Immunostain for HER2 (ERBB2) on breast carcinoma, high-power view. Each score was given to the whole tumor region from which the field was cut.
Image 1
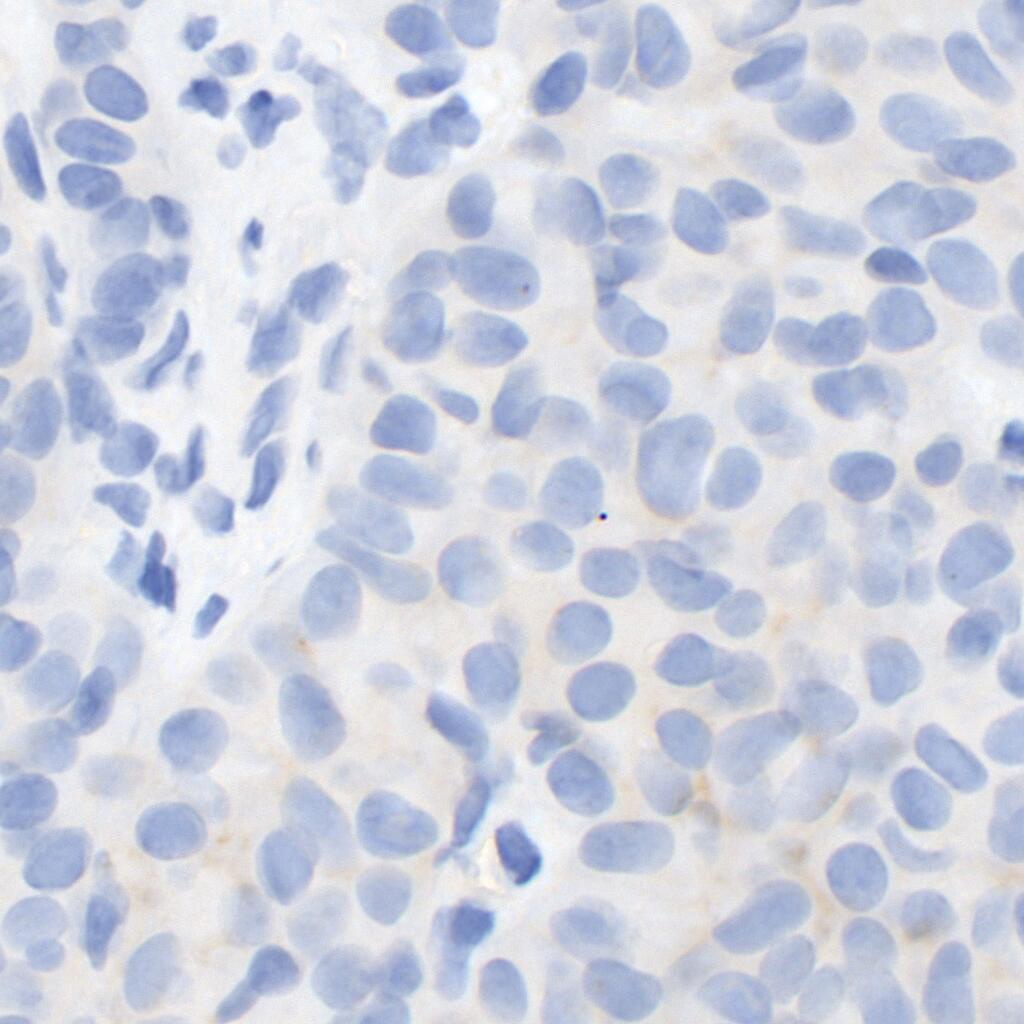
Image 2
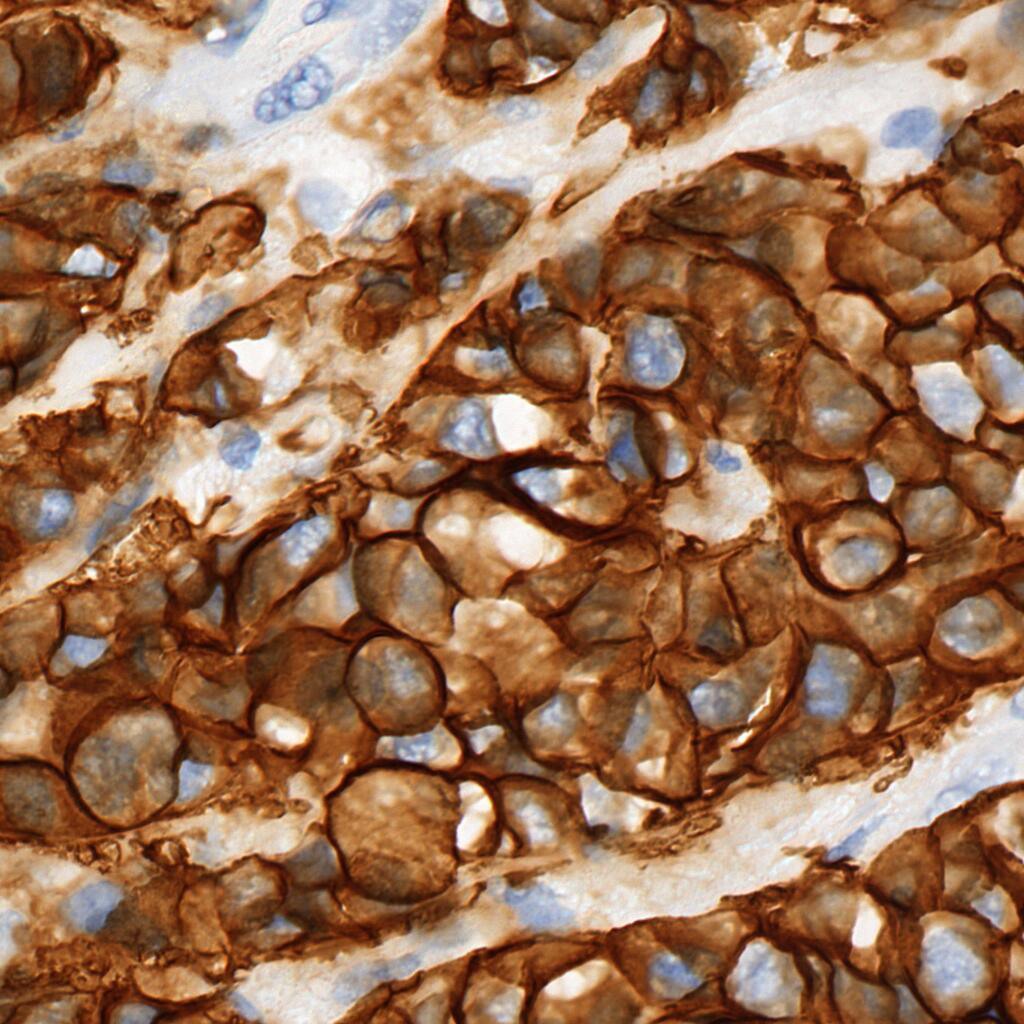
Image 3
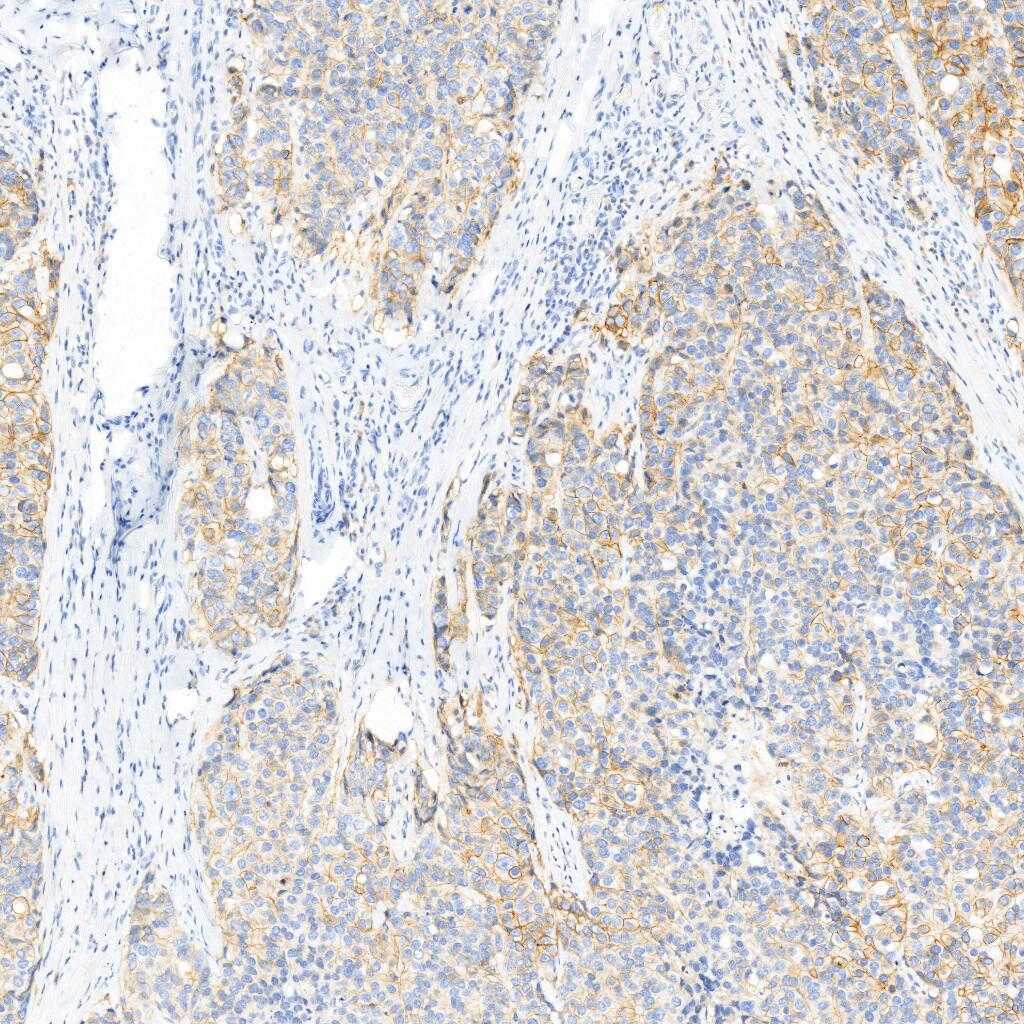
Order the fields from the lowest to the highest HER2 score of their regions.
Image 1 (0), Image 3 (2+), Image 2 (3+).
Image 1: negative.
Image 2: positive.
Image 3: equivocal.